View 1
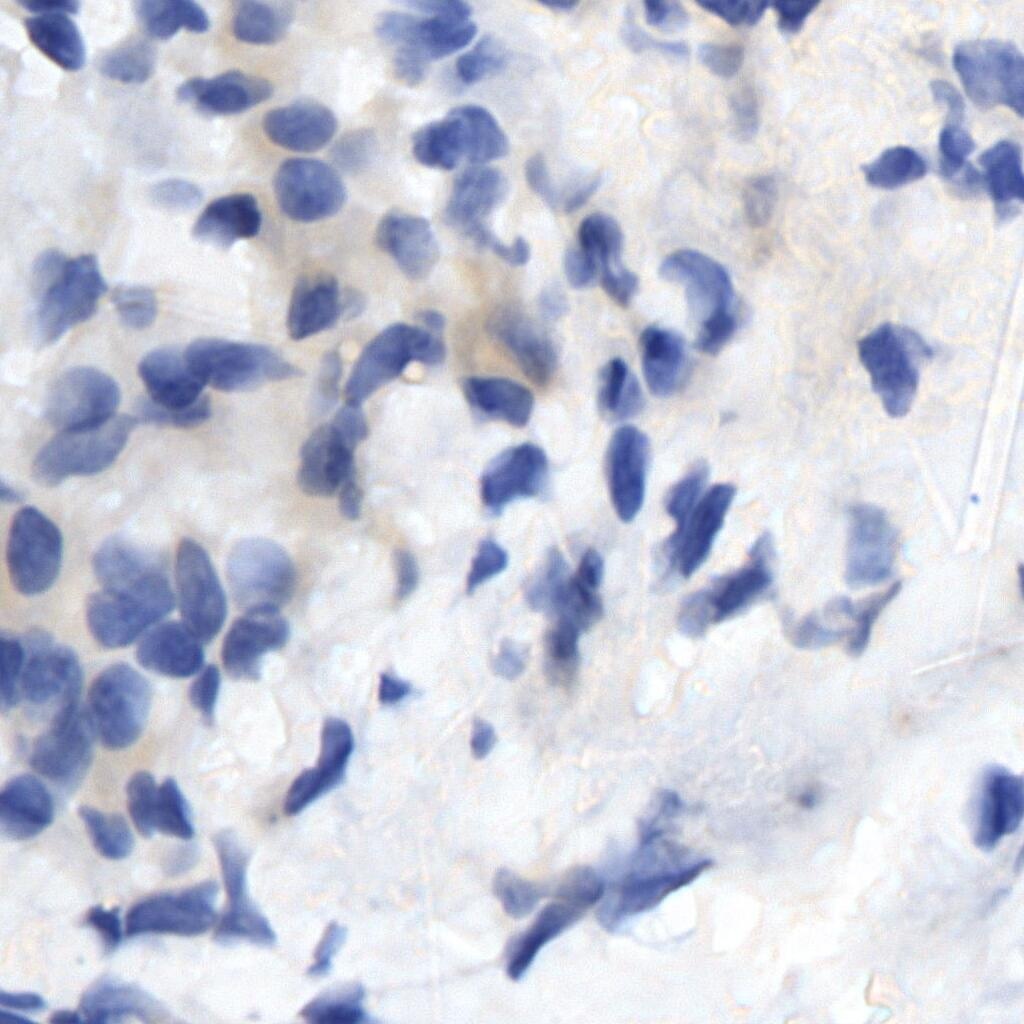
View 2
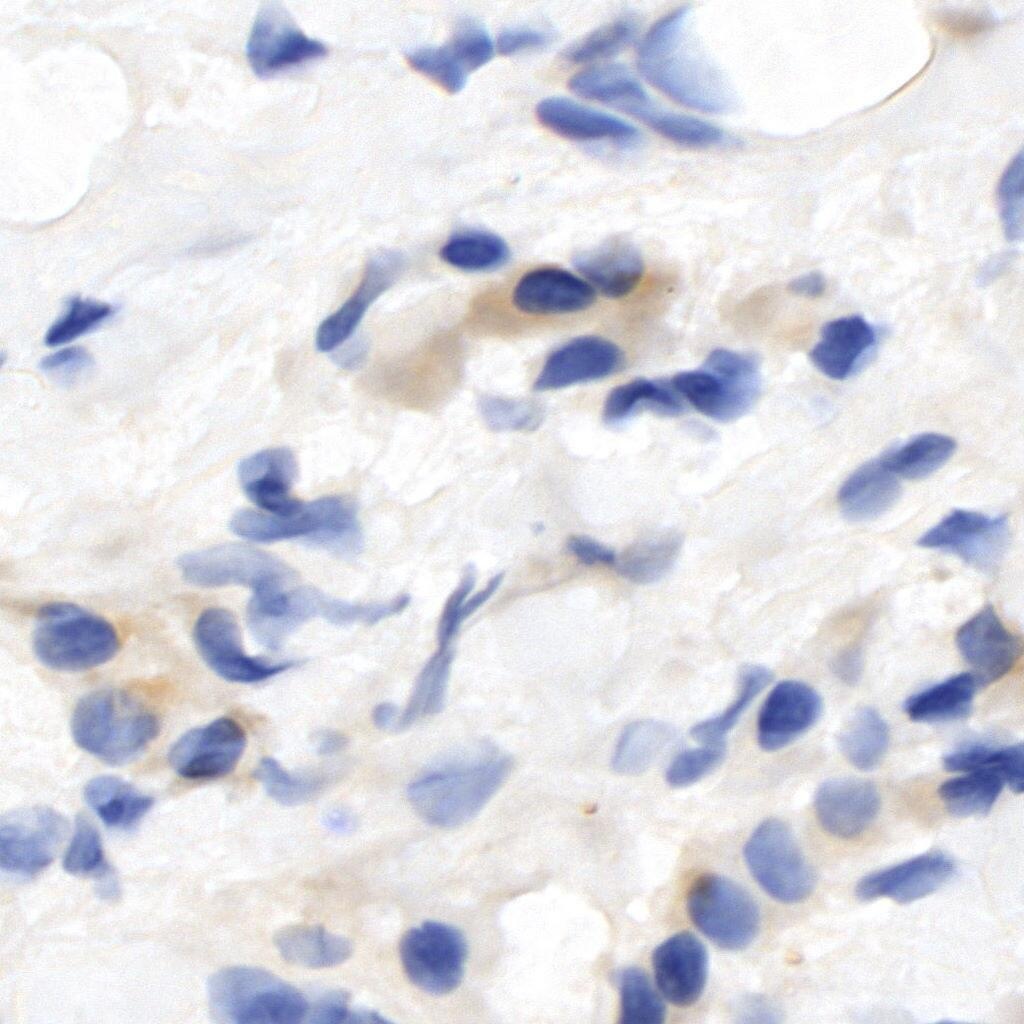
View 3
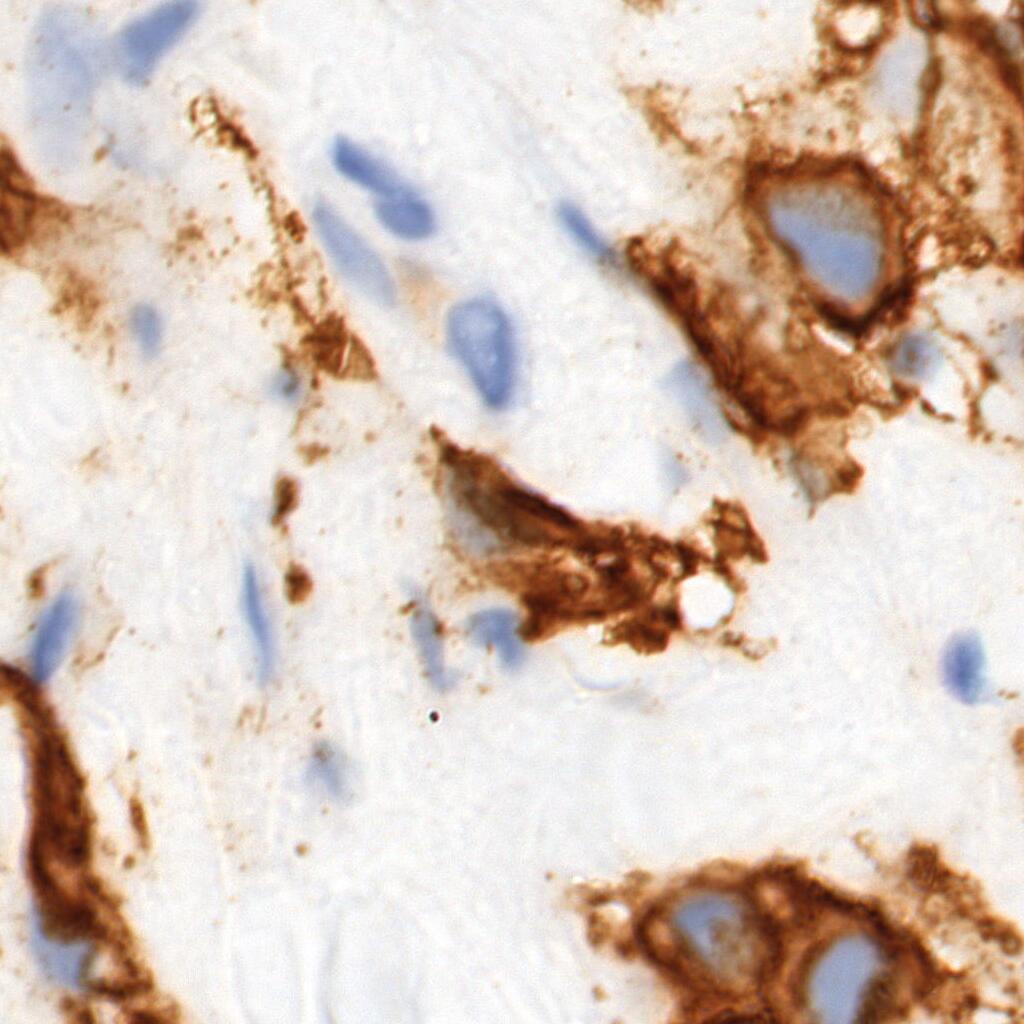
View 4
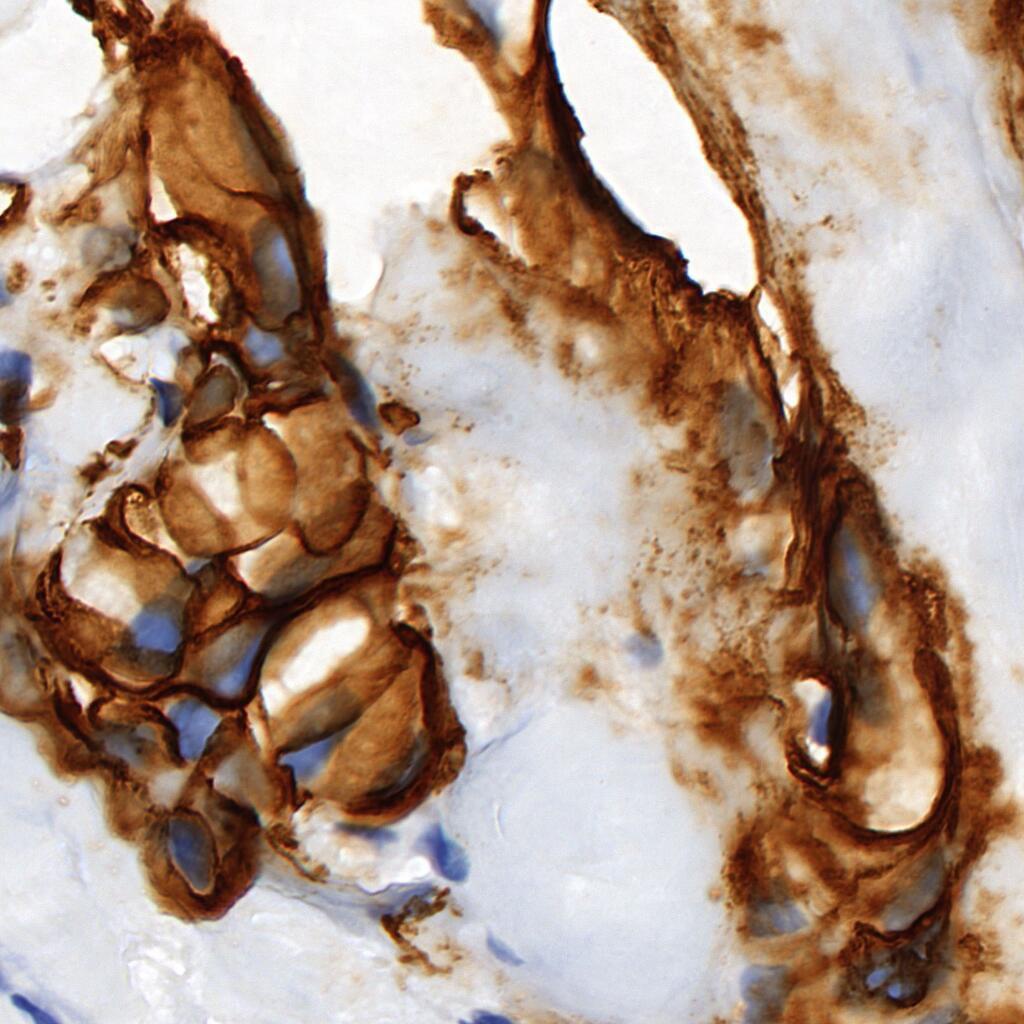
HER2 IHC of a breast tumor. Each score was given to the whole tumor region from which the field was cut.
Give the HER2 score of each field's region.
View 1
Region's HER2 IHC score: 0, negative.
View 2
HER2 score of the region: 0, negative.
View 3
HER2 score of the region: 3+, positive. This score means intense, complete circumferential membrane staining in over 10% of tumor cells.
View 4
Region's HER2 IHC score: 3+ (positive).